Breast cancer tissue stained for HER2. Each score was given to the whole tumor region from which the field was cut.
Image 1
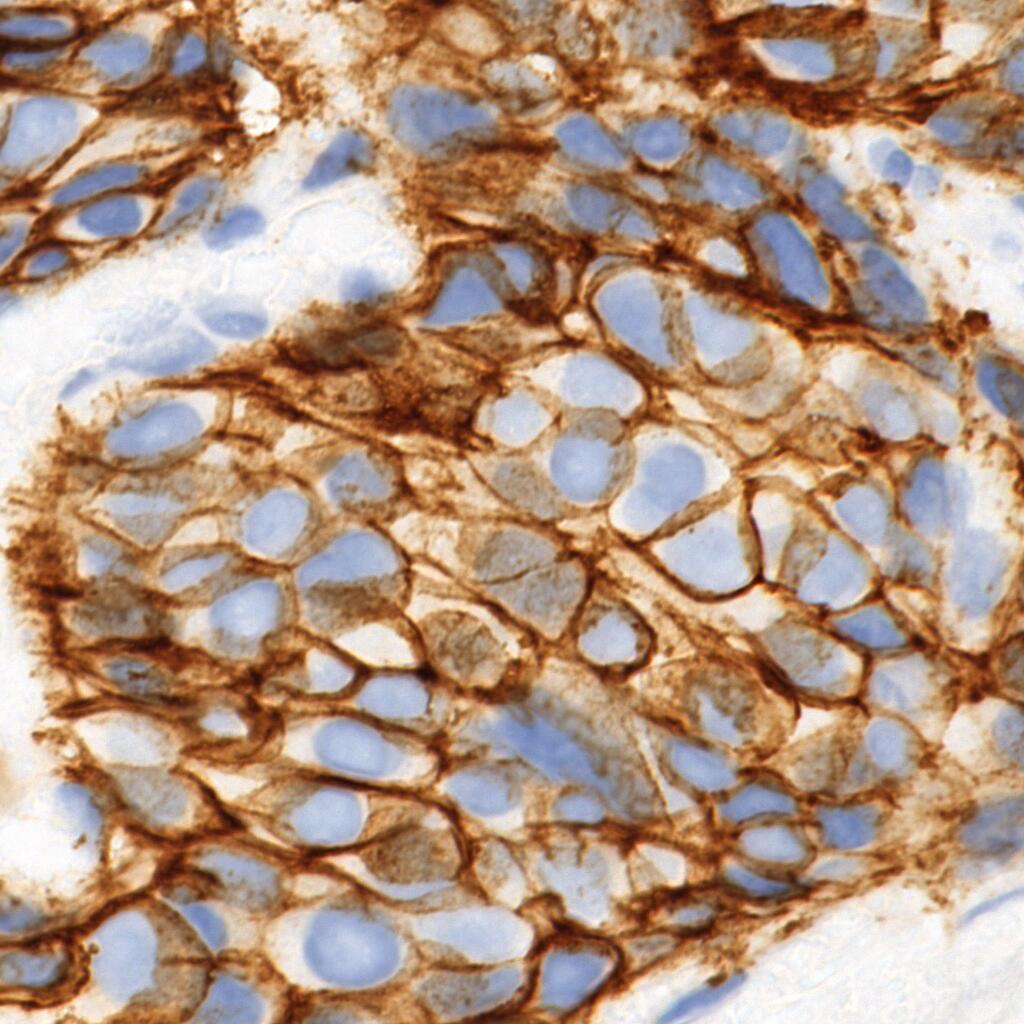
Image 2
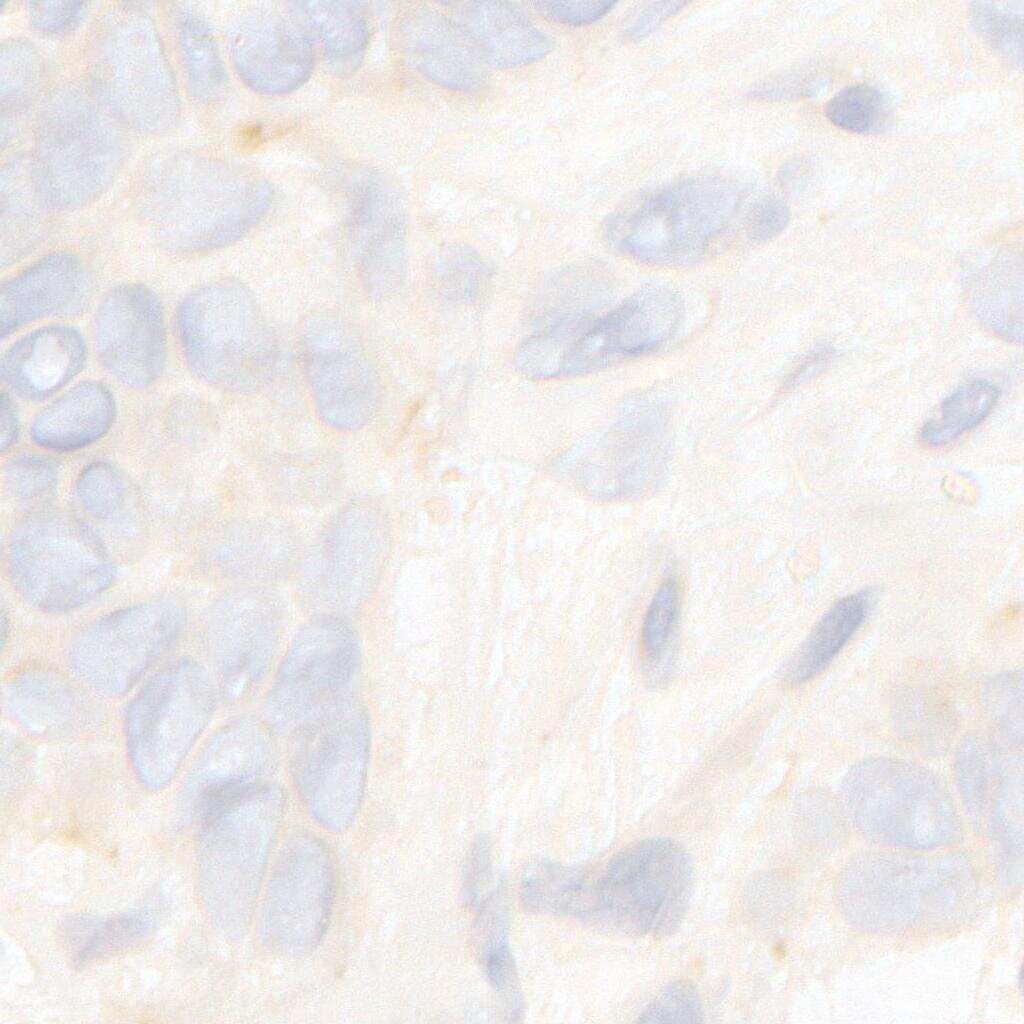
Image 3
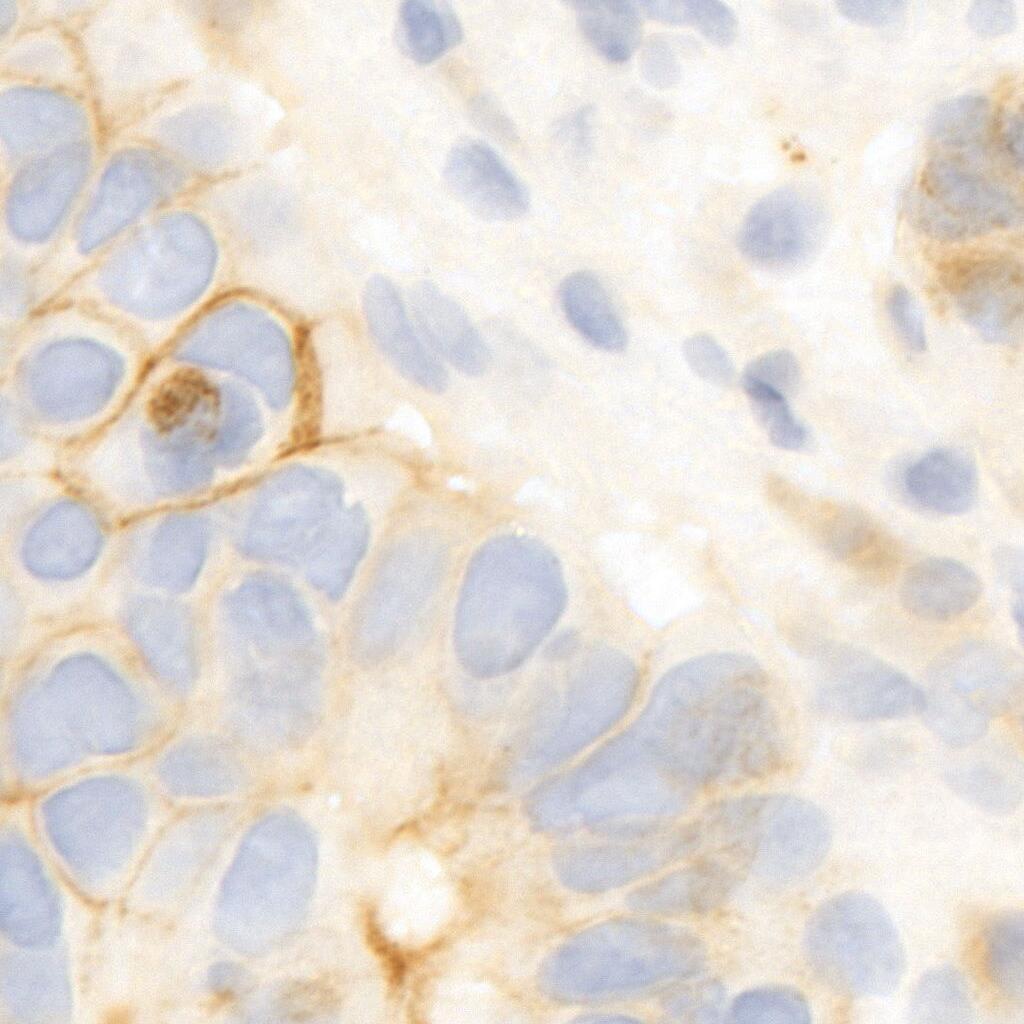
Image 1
{"region_her2_score": "3+", "interpretation": "positive"}
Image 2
{"region_her2_ihc_score": "0", "interpretation": "negative"}
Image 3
{"region_her2_score": "1+", "interpretation": "negative"}